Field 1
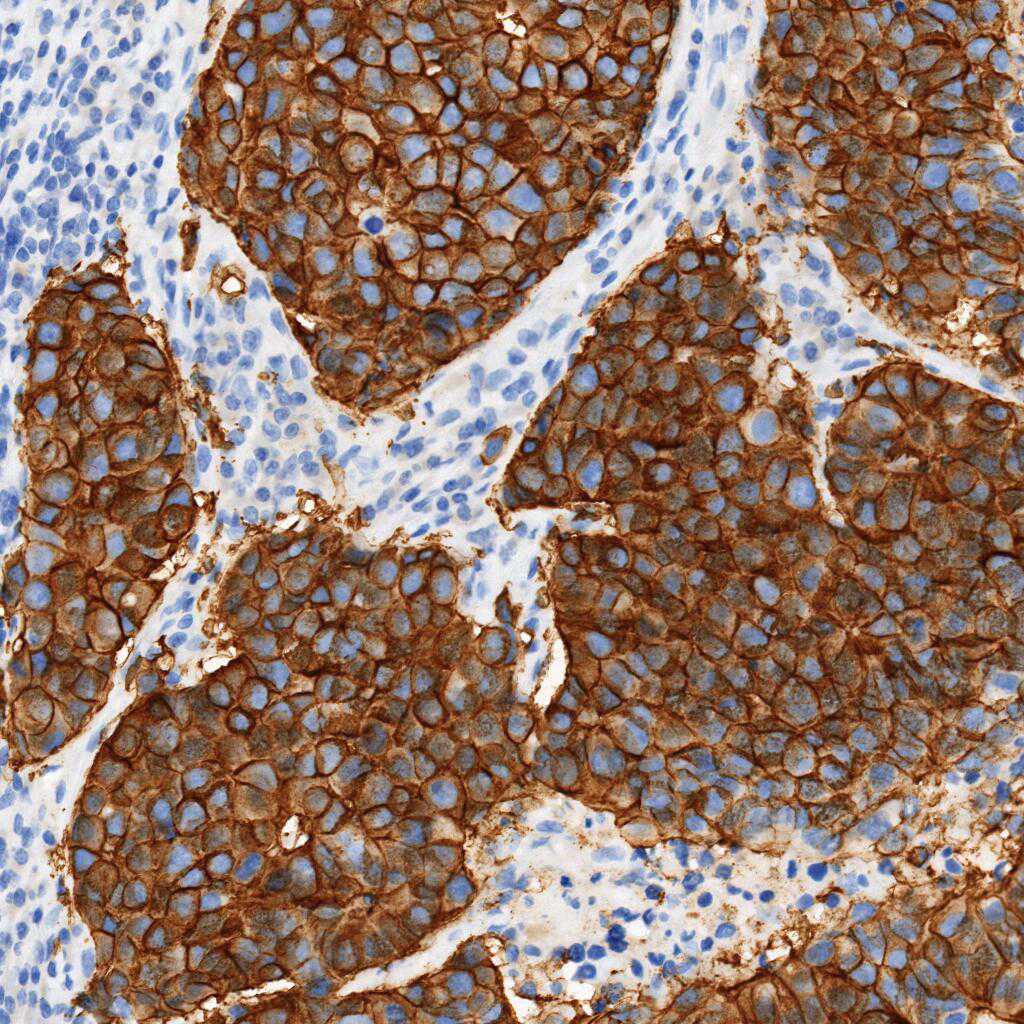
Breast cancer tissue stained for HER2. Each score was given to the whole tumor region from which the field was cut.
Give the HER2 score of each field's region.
IHC score of the tumor region: 3+, positive.
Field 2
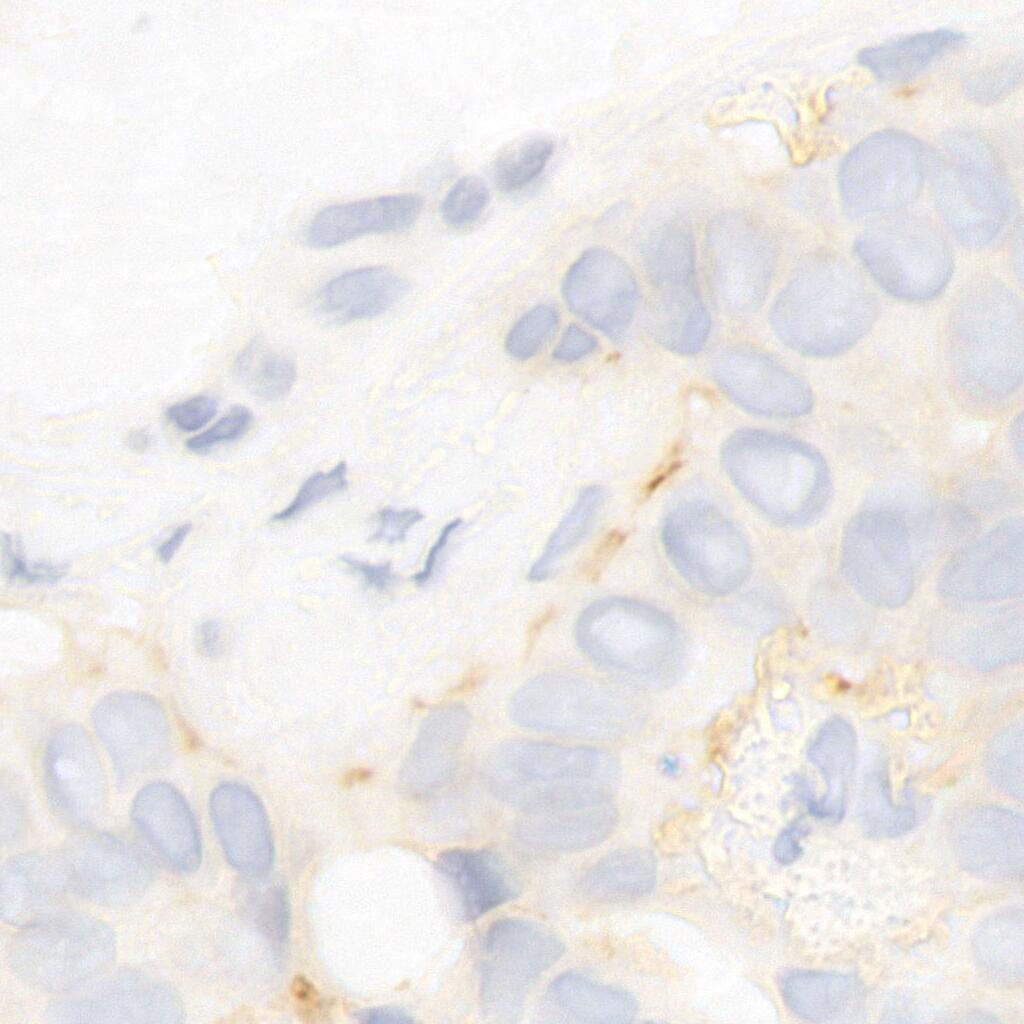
HER2 score of the region: 0, negative.
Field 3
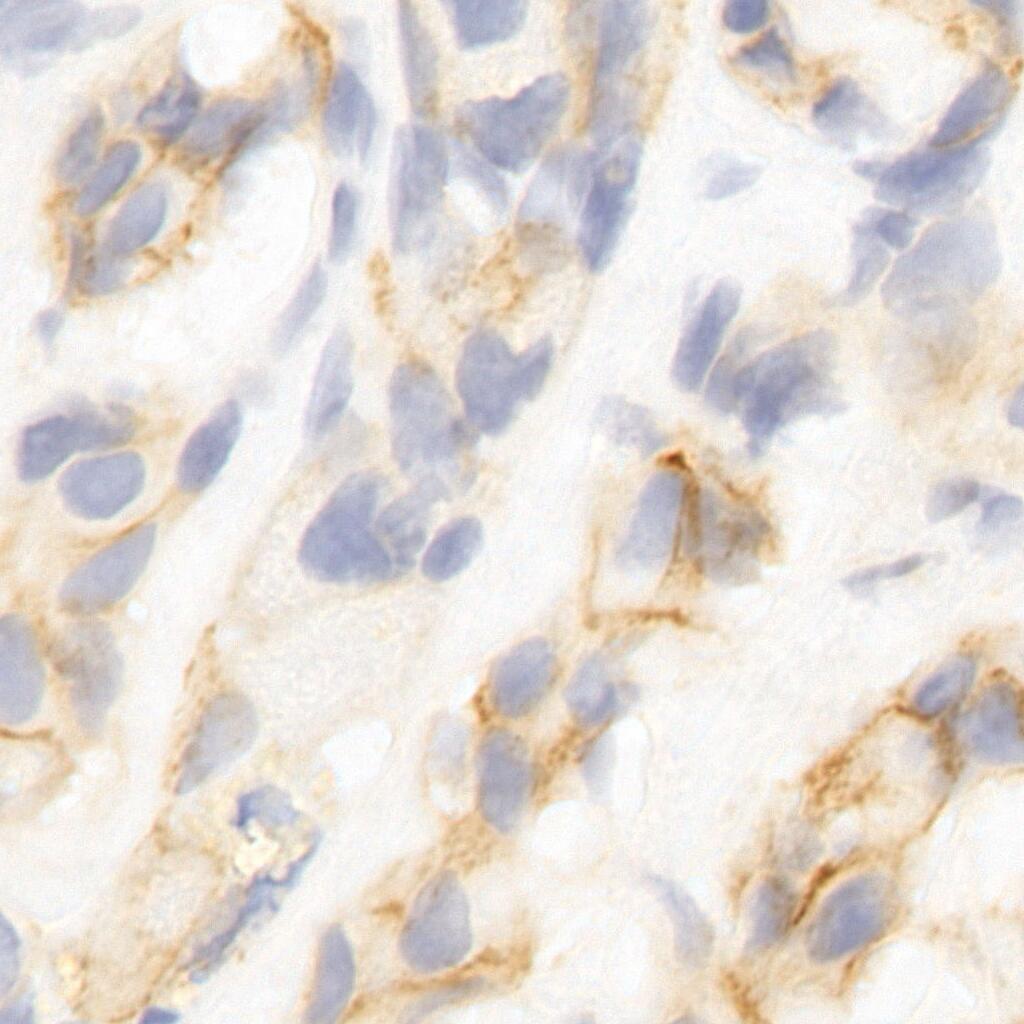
HER2 score of the region: 1+ (negative).
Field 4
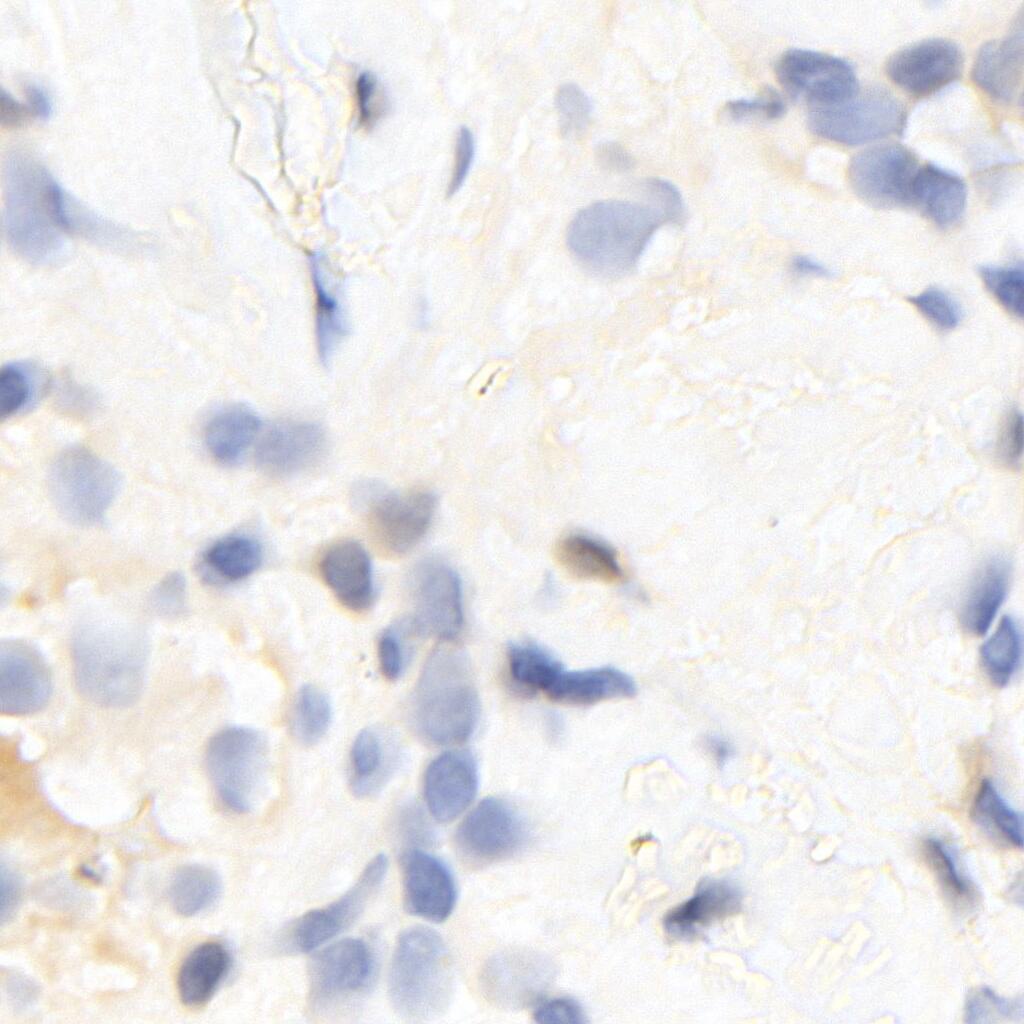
HER2 score of the region: 0 (negative).